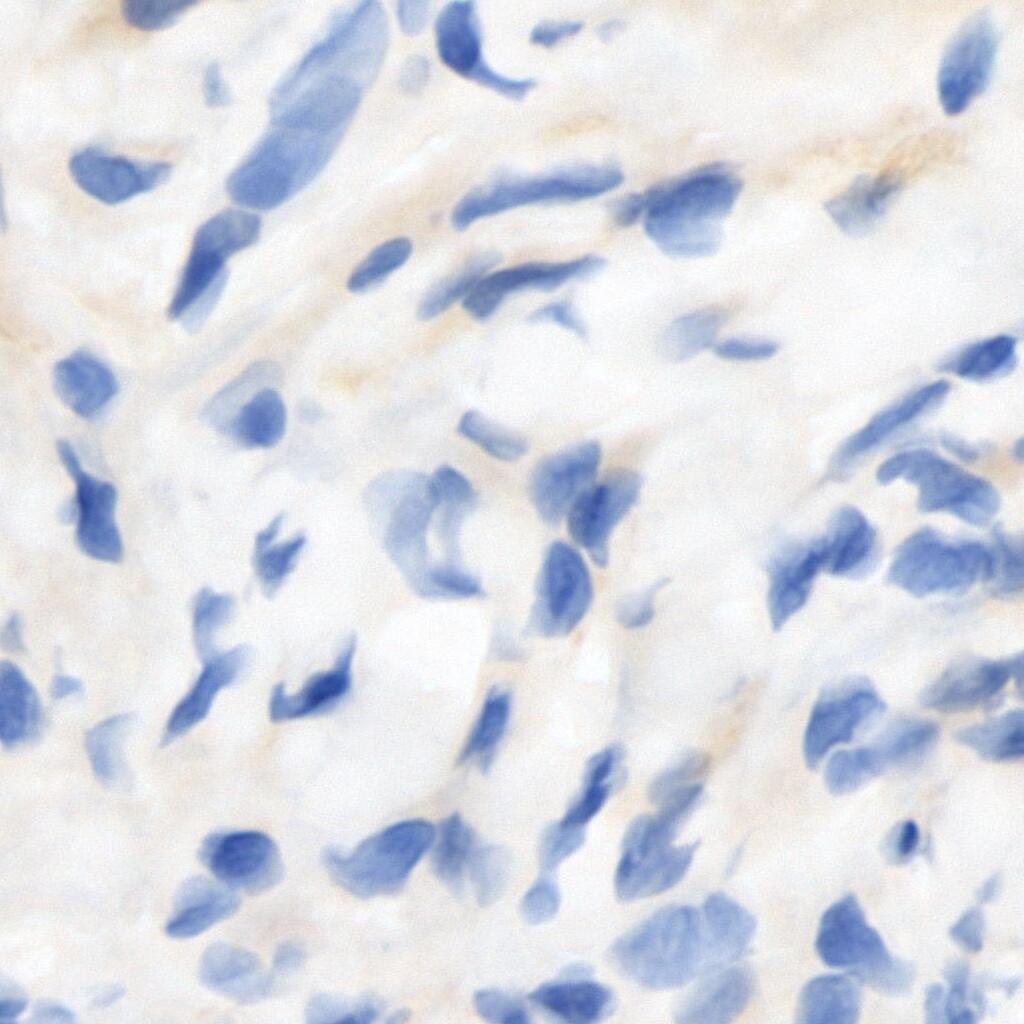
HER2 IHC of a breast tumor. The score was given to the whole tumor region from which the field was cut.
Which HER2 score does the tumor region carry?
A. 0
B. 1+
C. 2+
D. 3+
A. 0